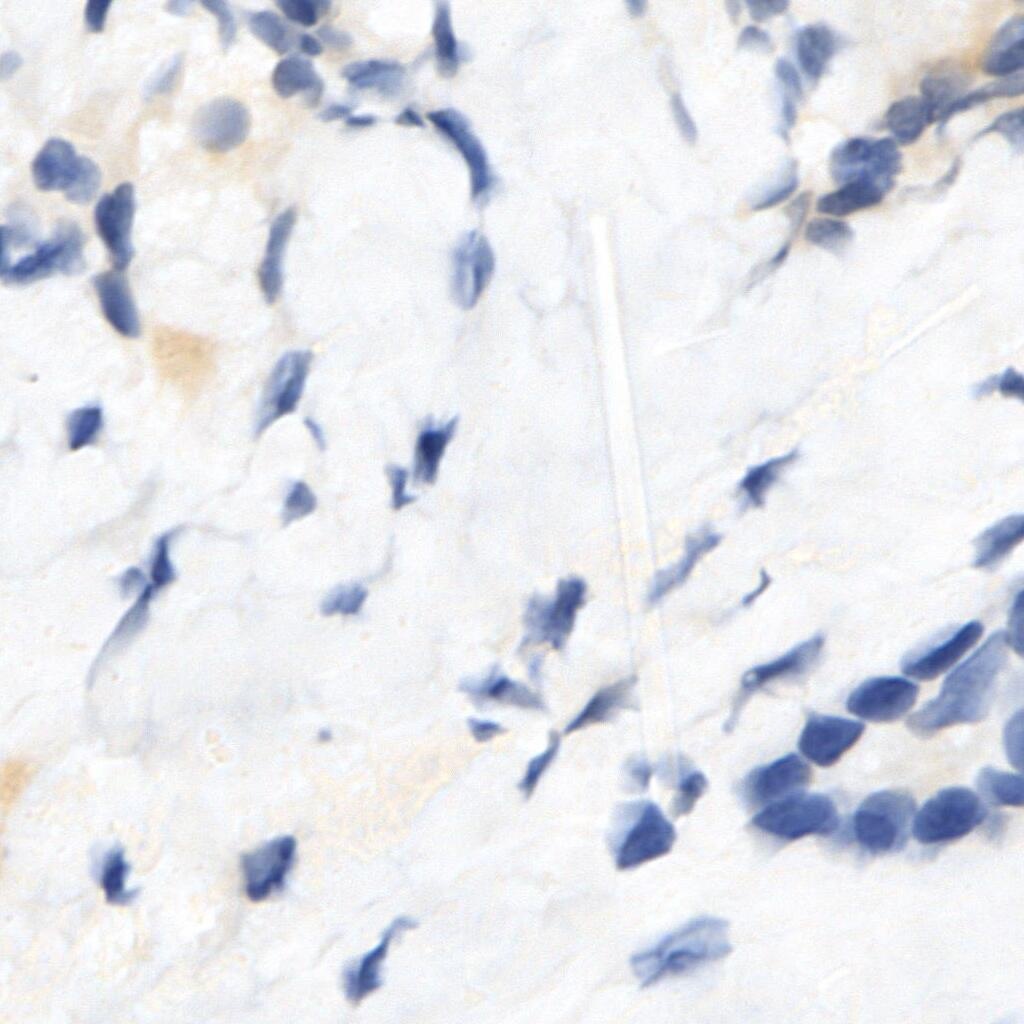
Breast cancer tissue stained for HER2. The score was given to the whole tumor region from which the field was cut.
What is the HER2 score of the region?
The region scores 0, which is negative. One field does not decide a patient's score, which is read over all tumor cells in the specimen.